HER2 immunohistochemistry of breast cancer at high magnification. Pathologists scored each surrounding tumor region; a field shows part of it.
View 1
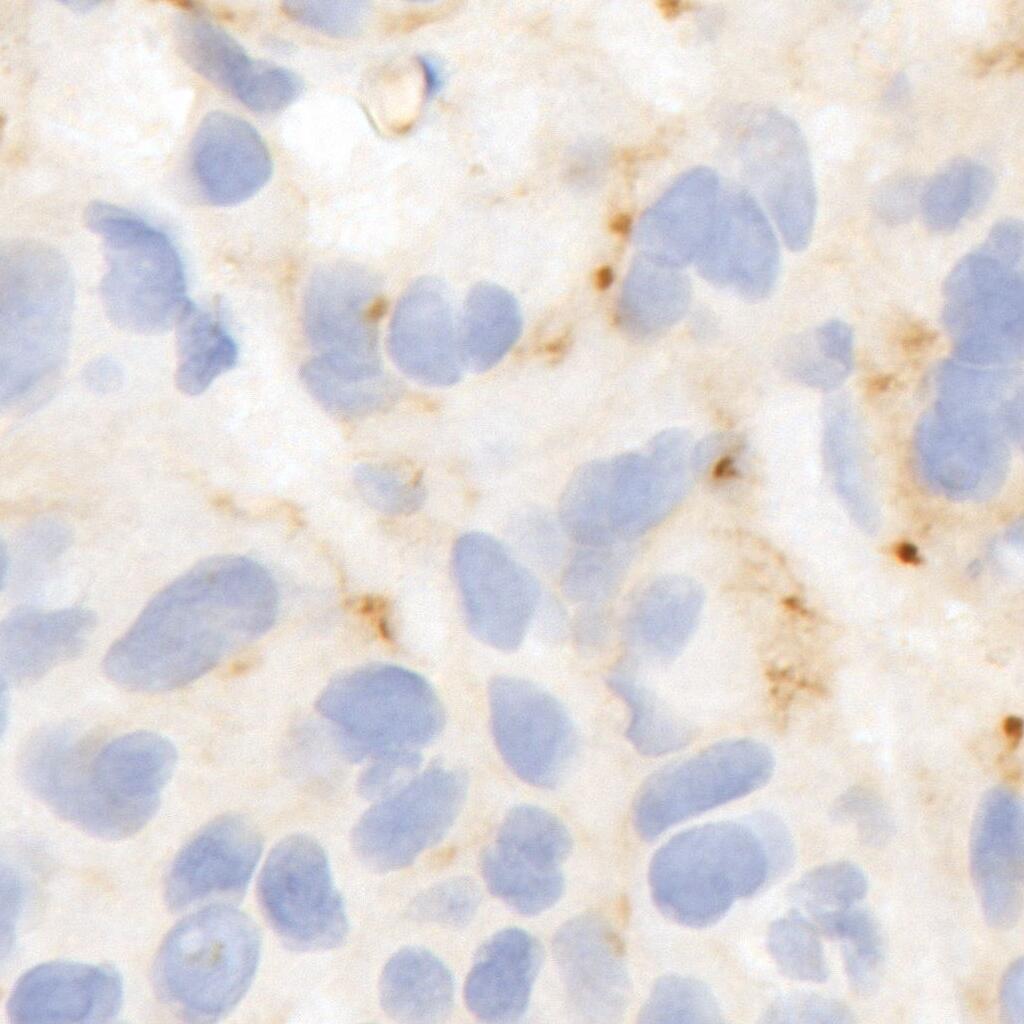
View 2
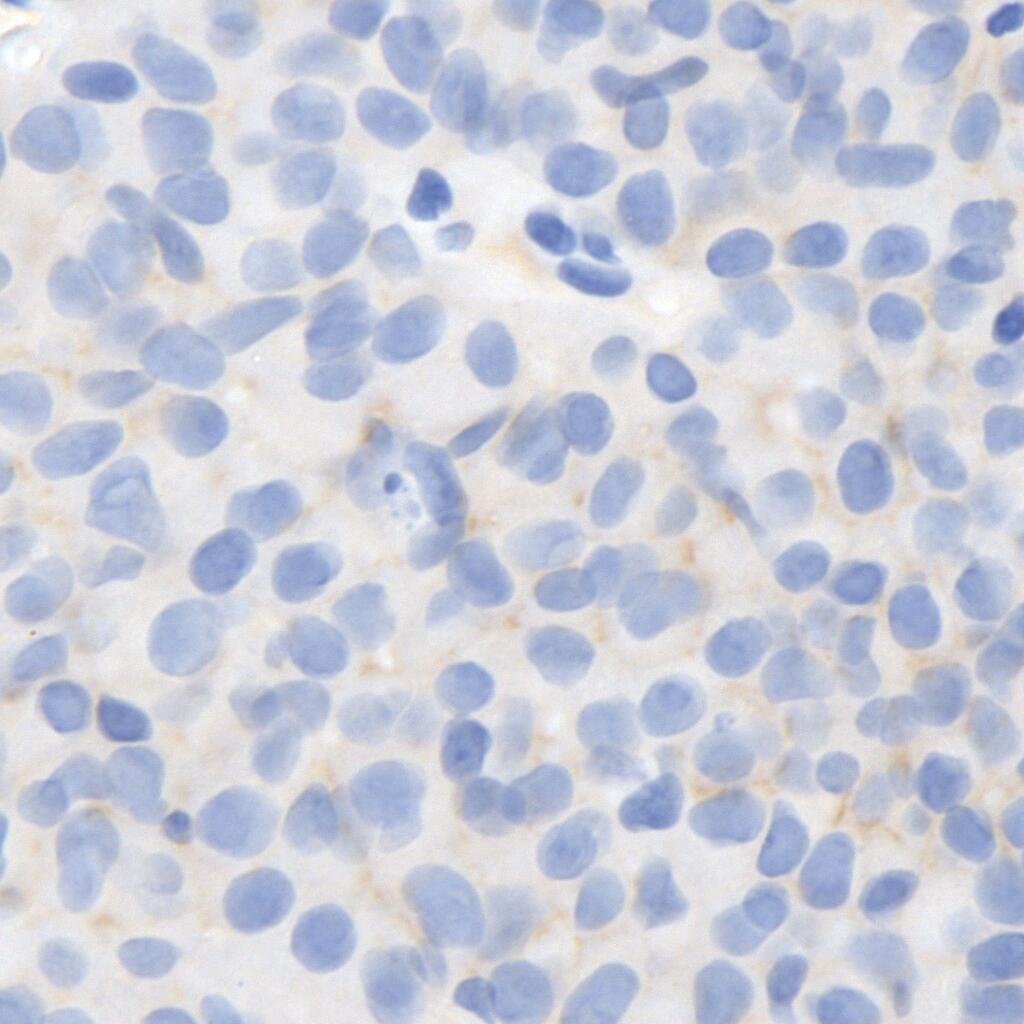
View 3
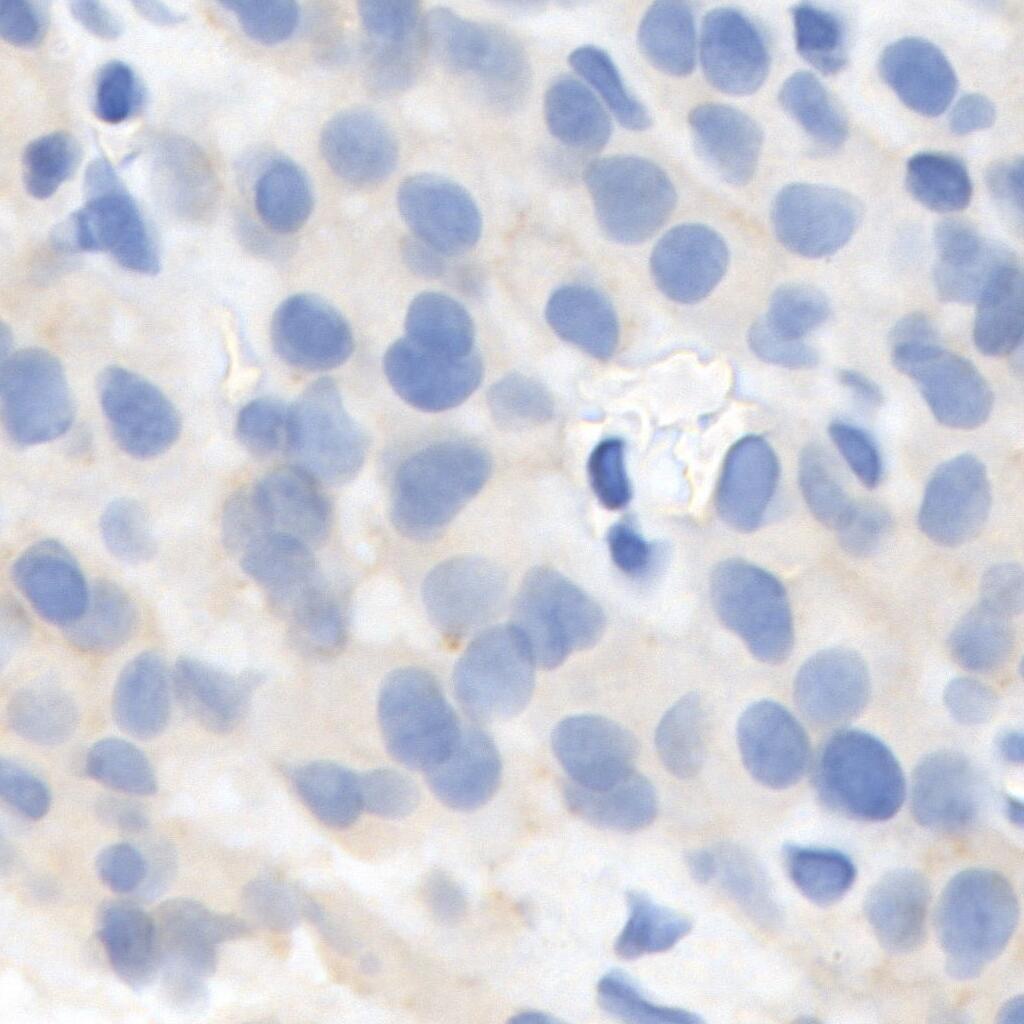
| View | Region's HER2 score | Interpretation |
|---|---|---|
| 1 | 1+ | negative |
| 2 | 0 | negative |
| 3 | 0 | negative |